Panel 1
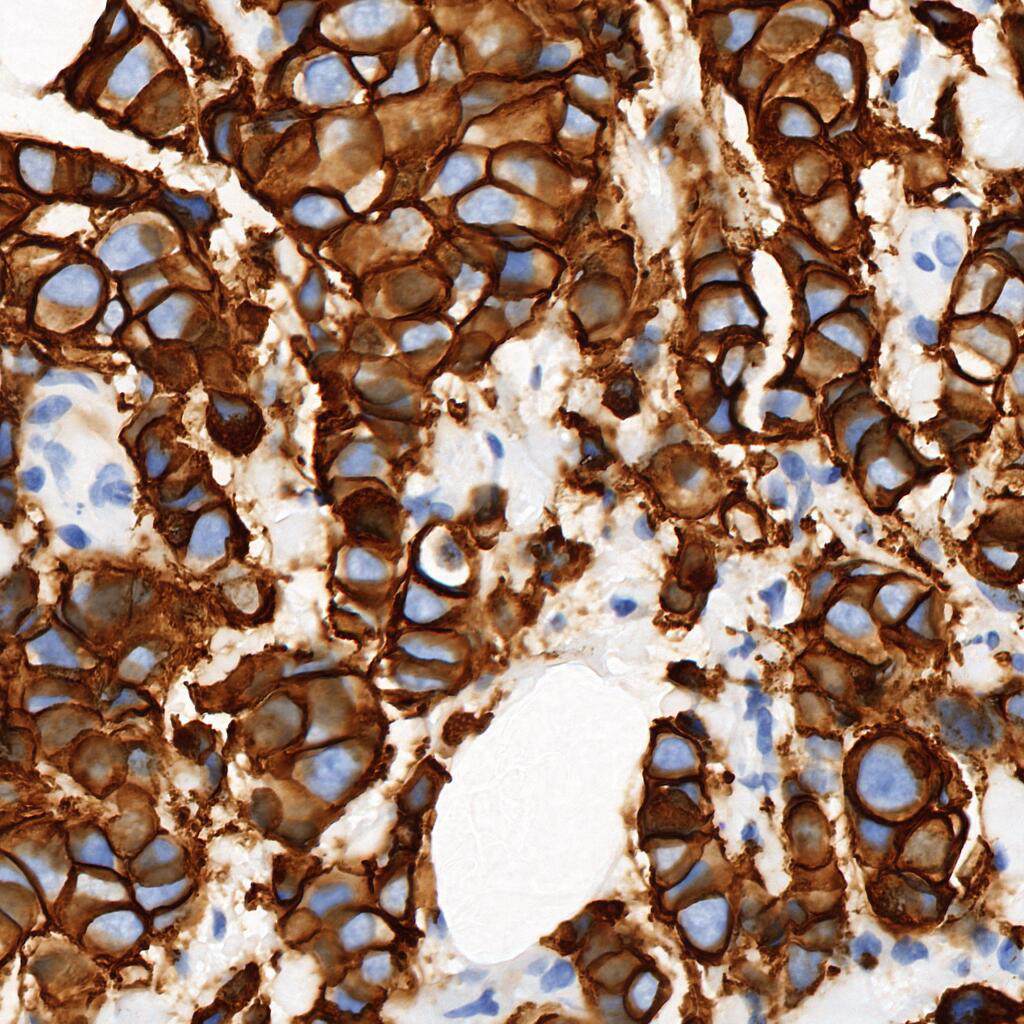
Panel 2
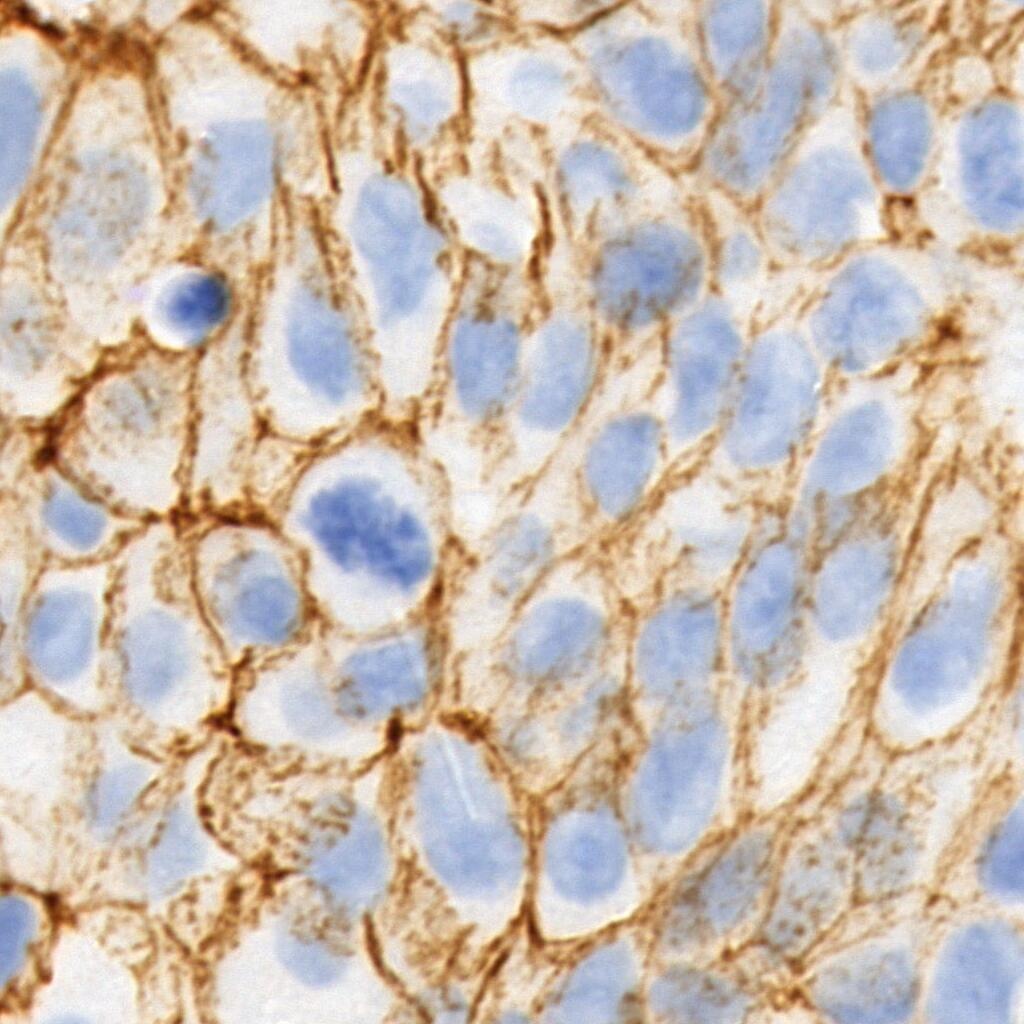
HER2 immunohistochemistry of breast cancer at high magnification.
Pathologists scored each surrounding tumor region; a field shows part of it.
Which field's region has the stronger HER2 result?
The region of Panel 1 (3+) scores higher than the region of Panel 2 (2+).
Panel 1: positive.
Panel 2: equivocal.